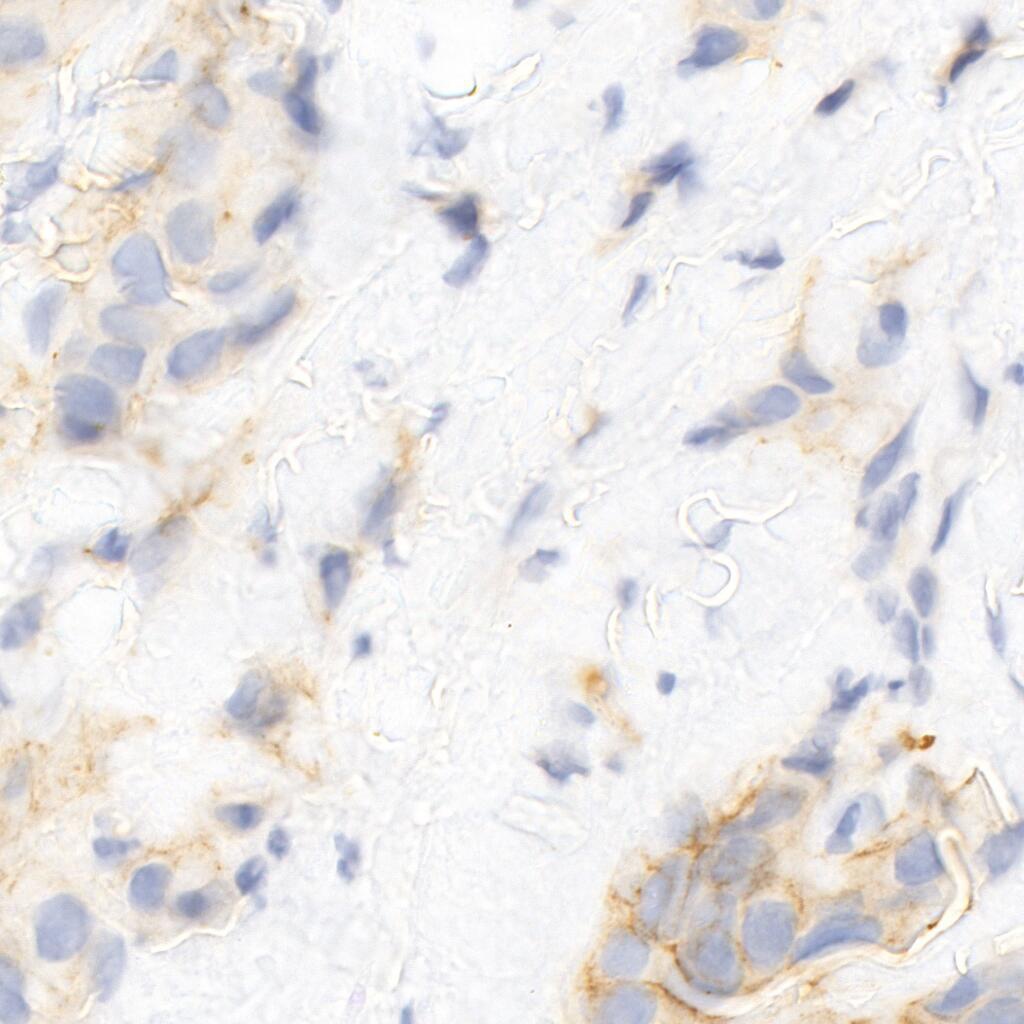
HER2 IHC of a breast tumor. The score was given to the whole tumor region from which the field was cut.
IHC score of the tumor region: 1+ (negative).